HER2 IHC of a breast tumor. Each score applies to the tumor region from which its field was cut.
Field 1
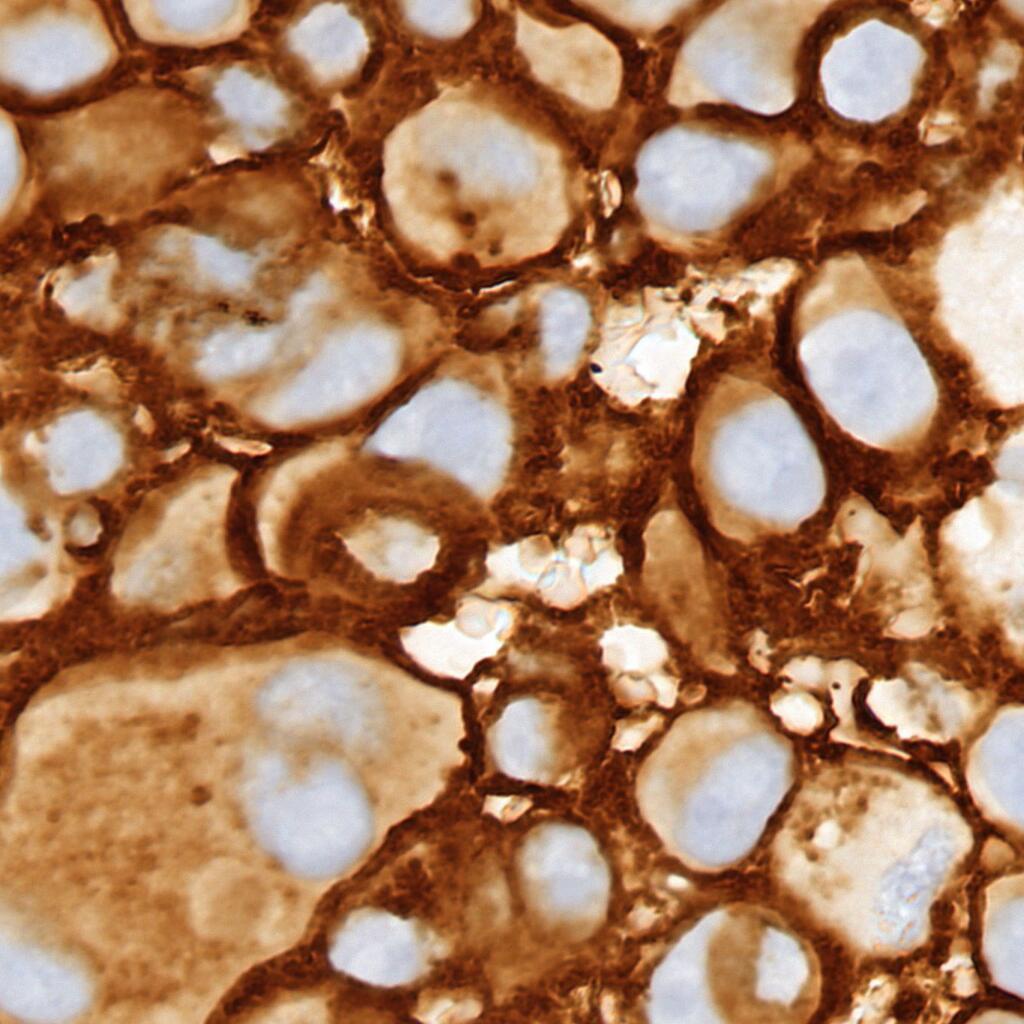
The region scores 3+, which is positive. A patient's HER2 score is read over the whole tumor, not one field.
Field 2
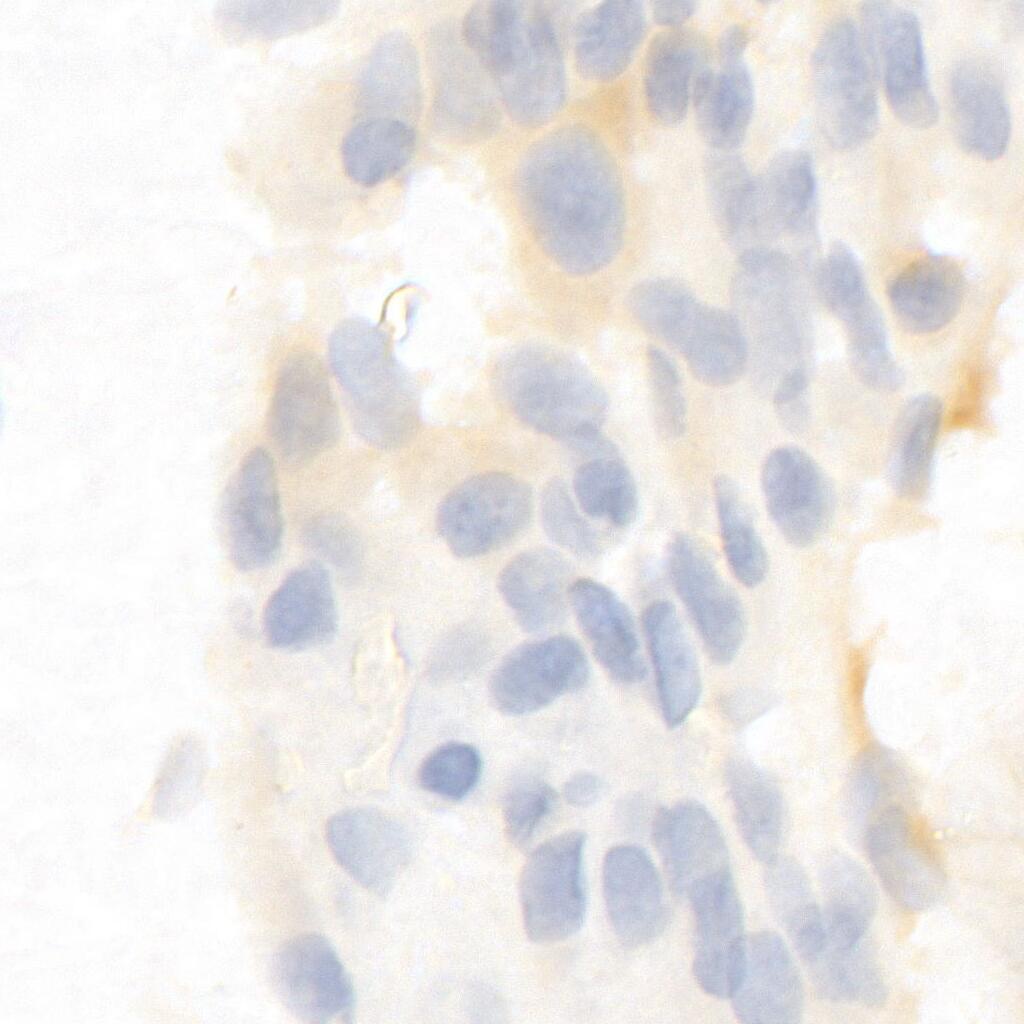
The region scores 1+, which is negative.
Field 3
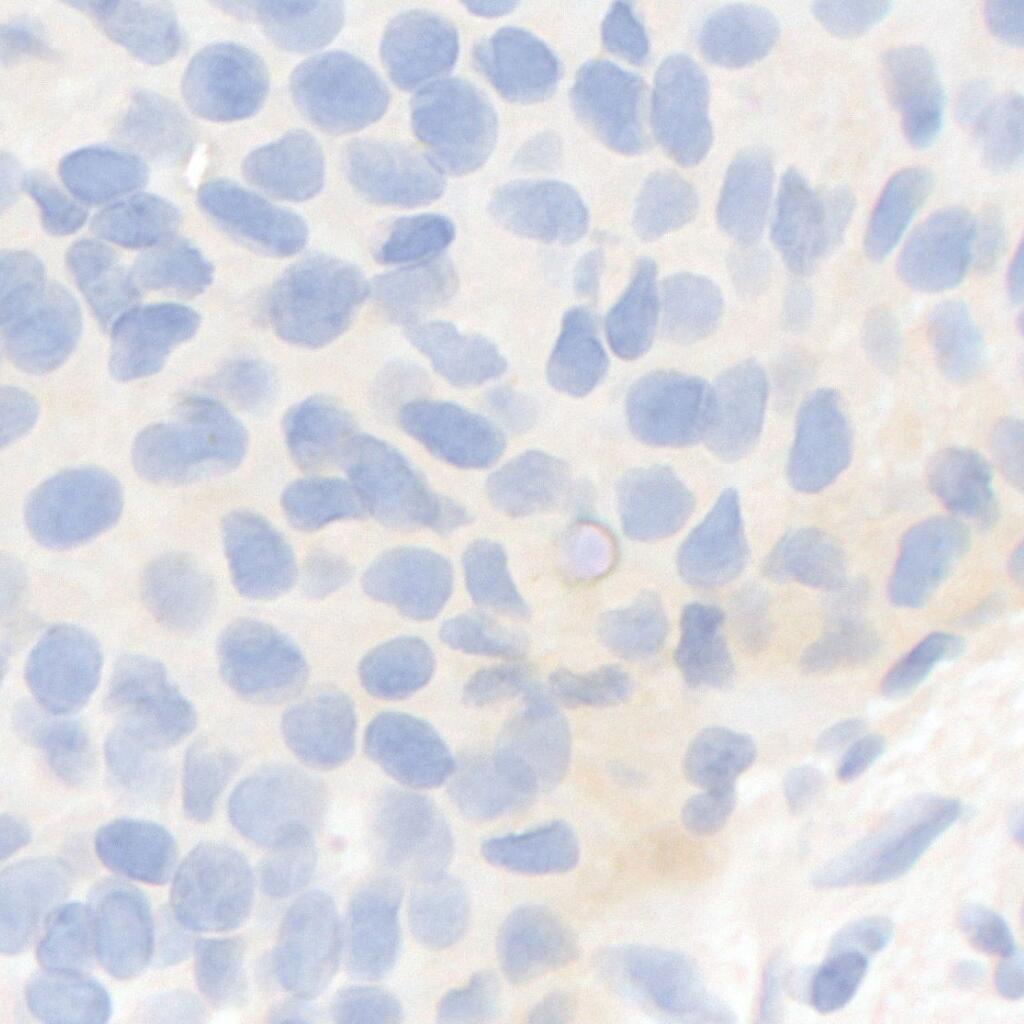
IHC score of the tumor region: 0 (negative).
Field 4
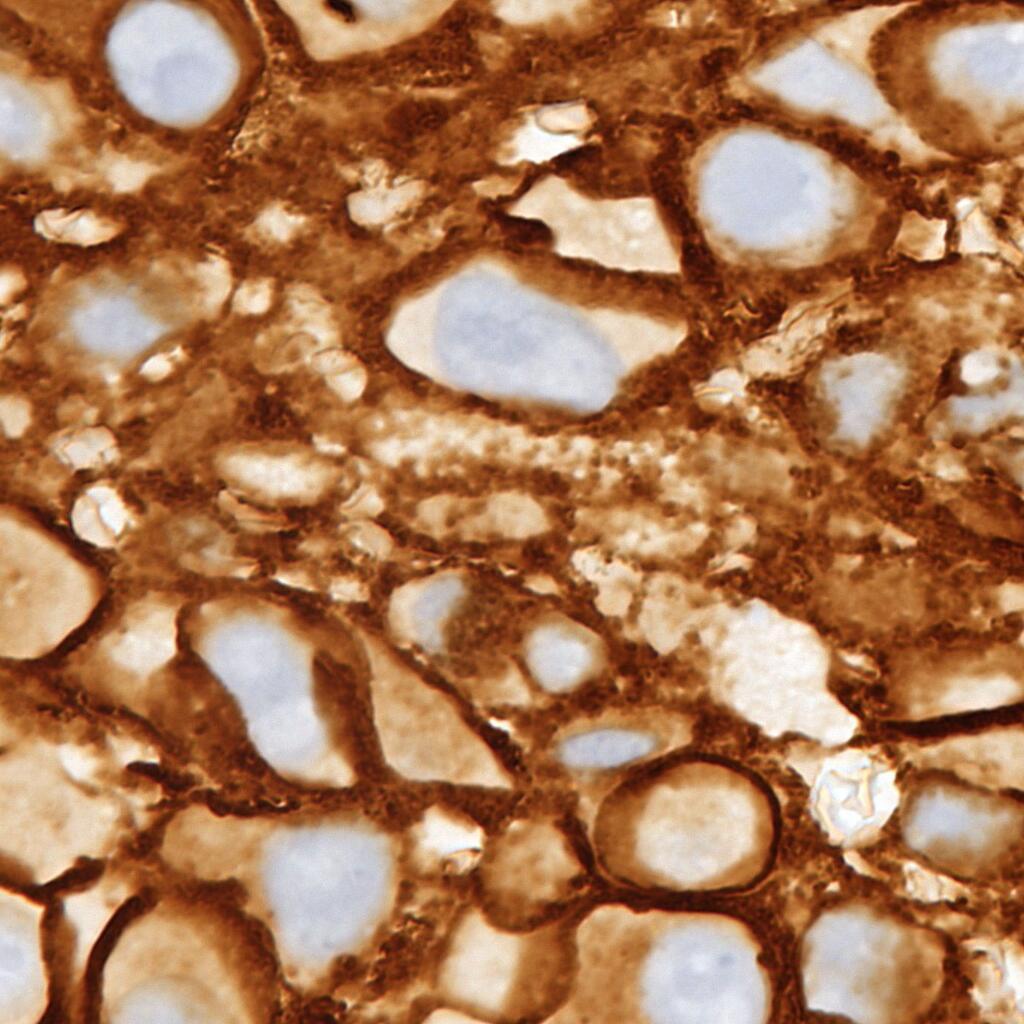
The region scores 3+, a score defined as intense, complete circumferential membrane staining in over 10% of tumor cells. The result is positive.